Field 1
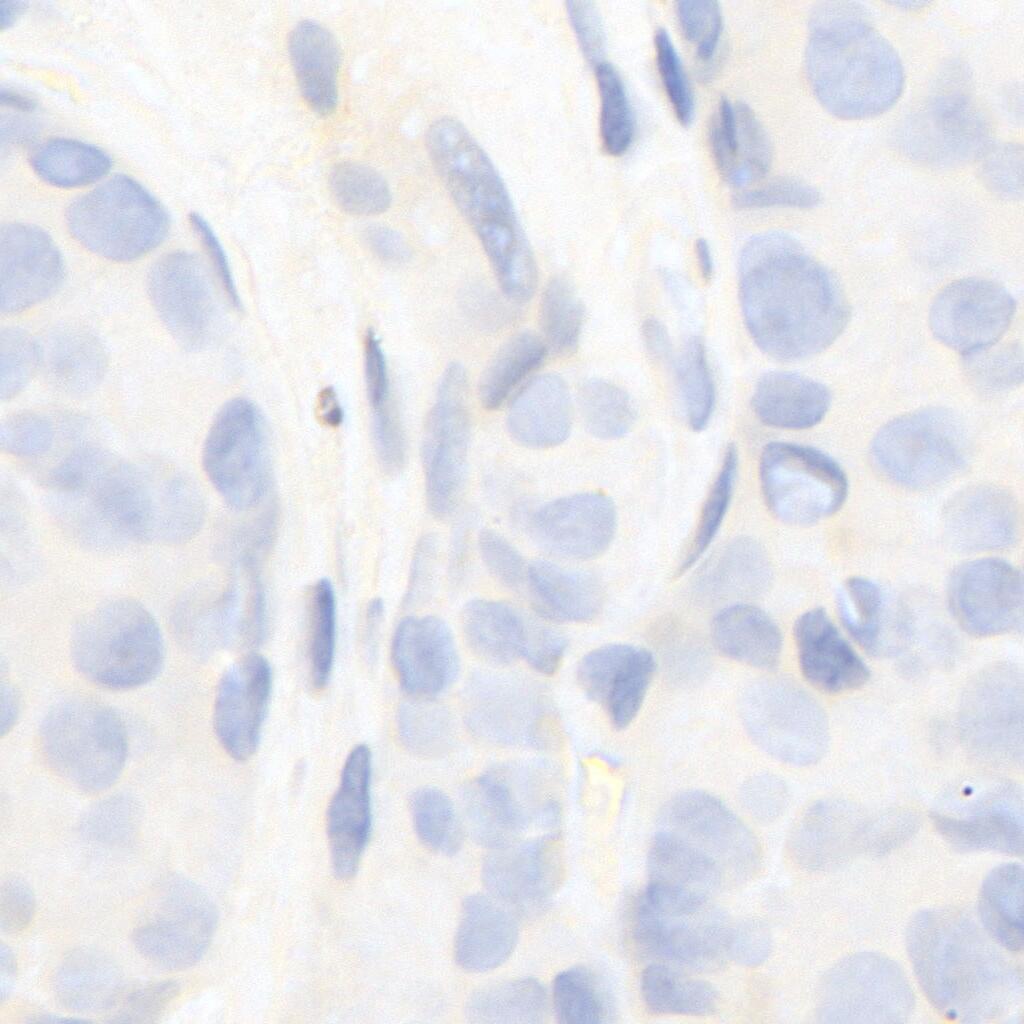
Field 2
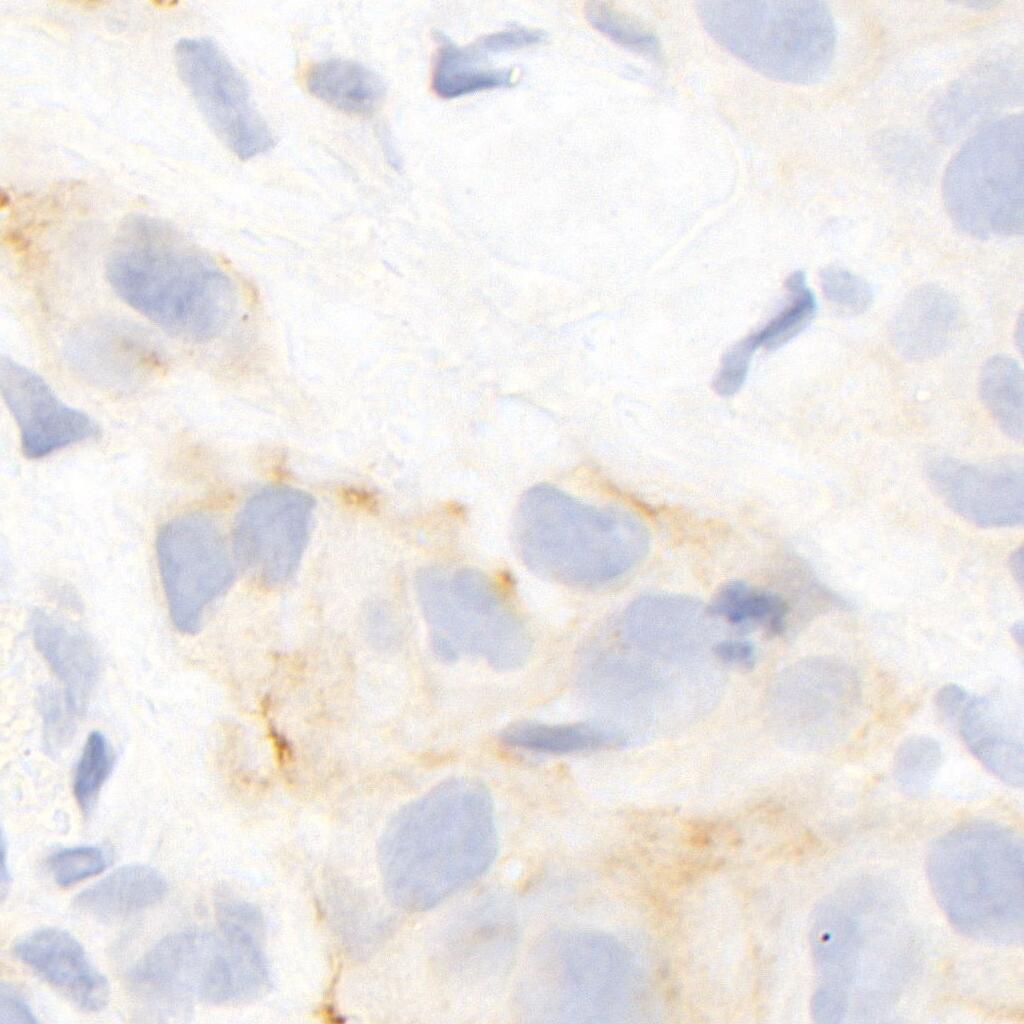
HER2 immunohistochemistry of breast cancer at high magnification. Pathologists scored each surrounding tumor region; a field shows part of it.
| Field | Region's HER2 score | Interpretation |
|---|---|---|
| 1 | 0 | negative |
| 2 | 1+ | negative |